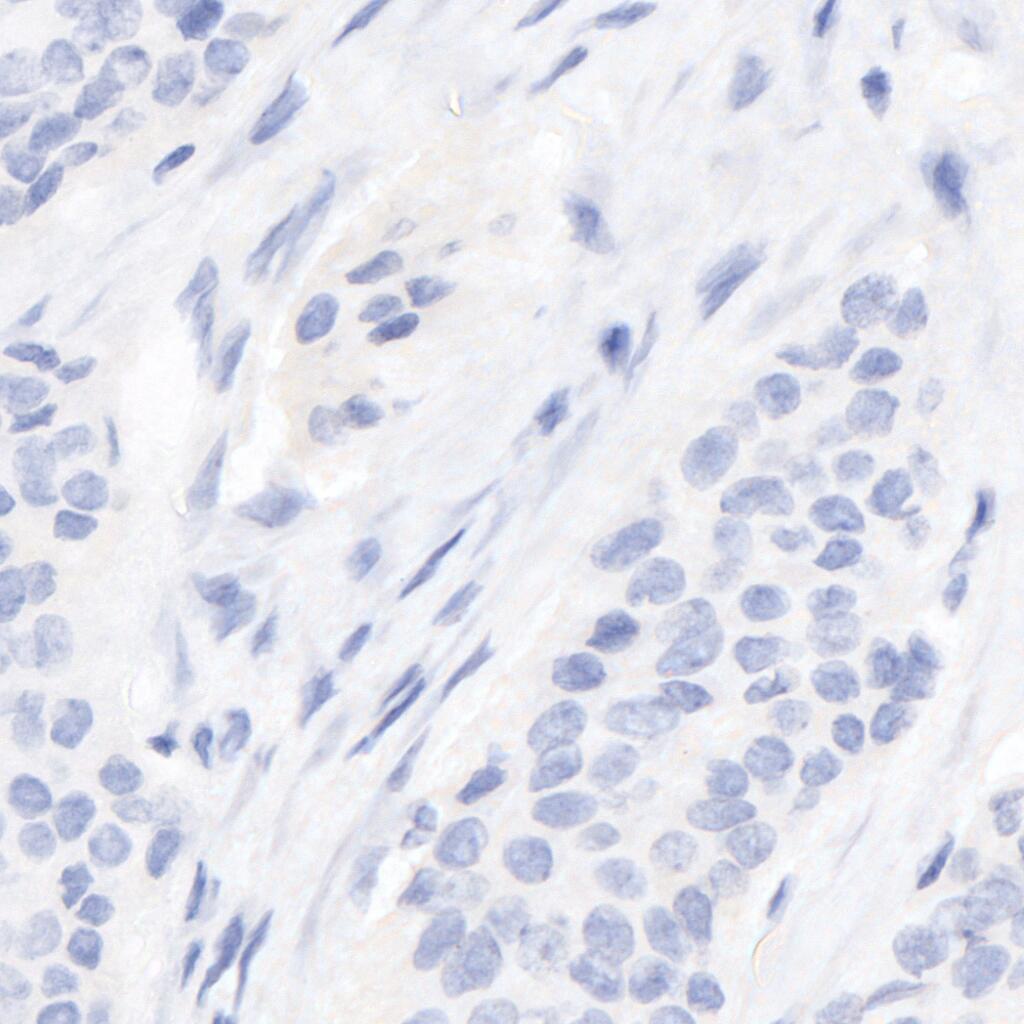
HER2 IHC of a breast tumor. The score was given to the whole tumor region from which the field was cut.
HER2 score of the region: 0
Interpretation: negative